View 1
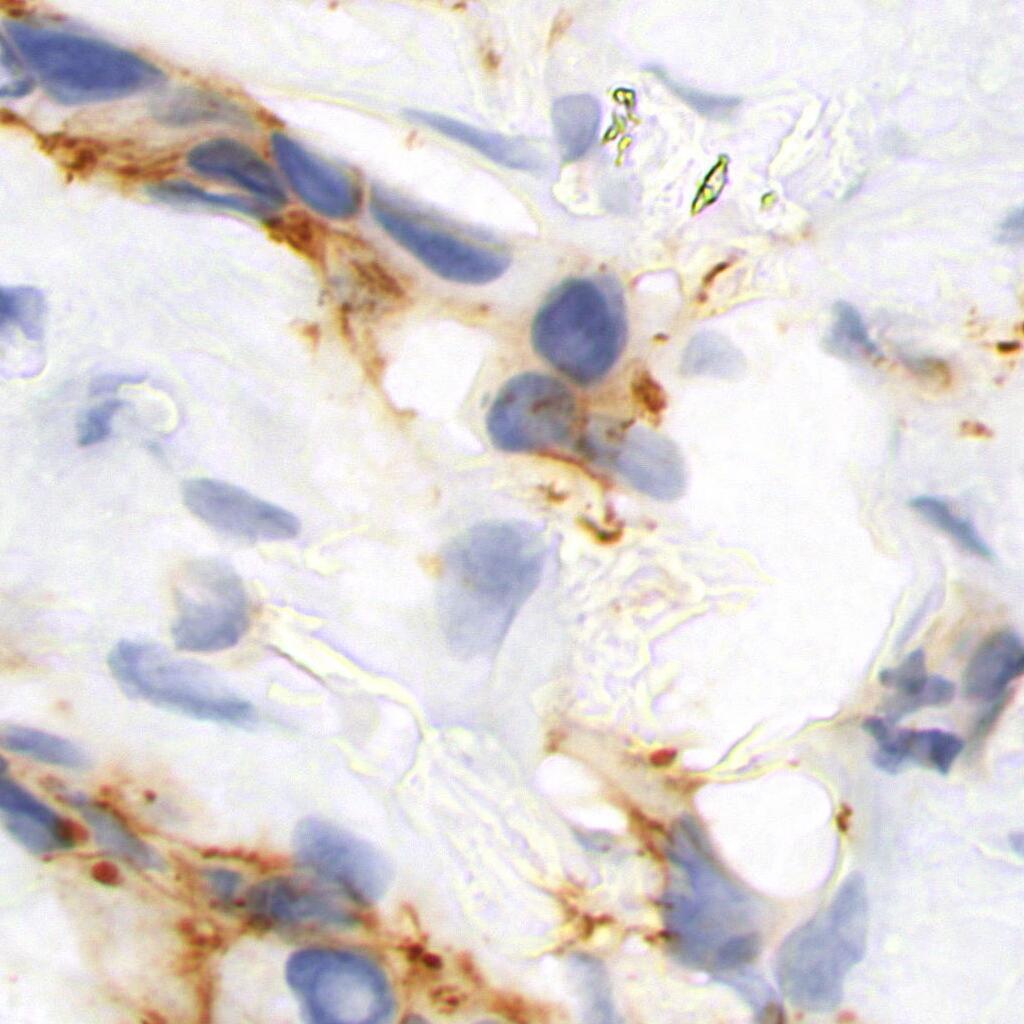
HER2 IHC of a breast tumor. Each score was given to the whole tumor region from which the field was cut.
{"region_her2_score": "1+", "interpretation": "negative"}
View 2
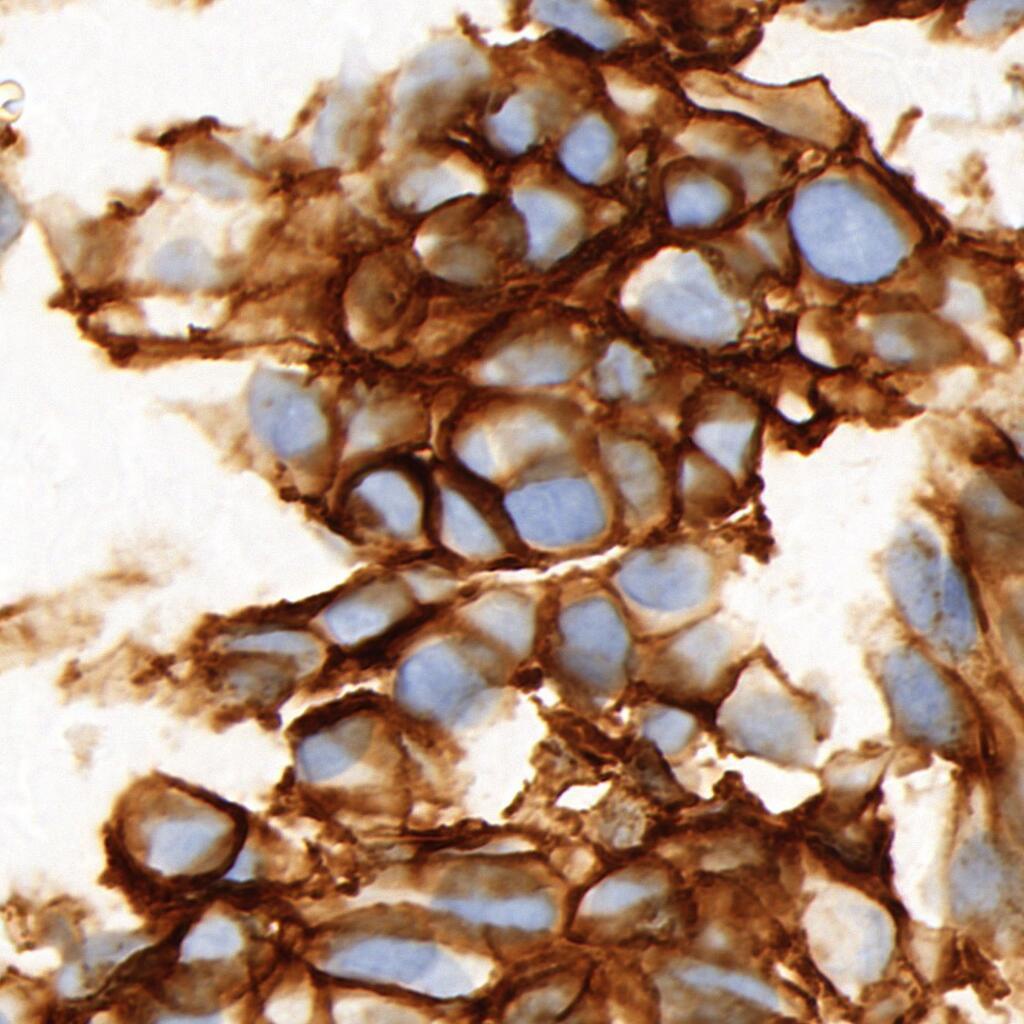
{"region_her2_ihc_score": "3+", "interpretation": "positive"}